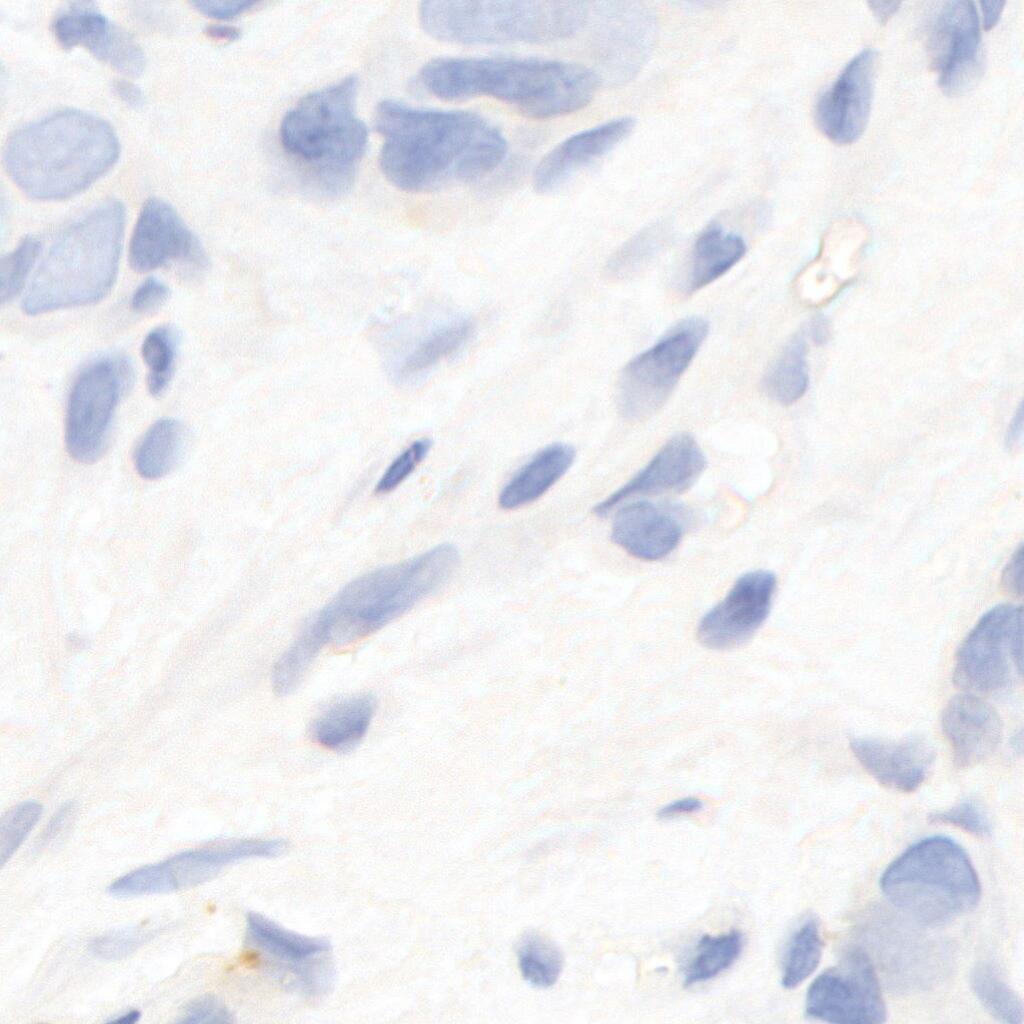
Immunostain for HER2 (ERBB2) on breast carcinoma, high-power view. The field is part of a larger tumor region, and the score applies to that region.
The region scores 0, which is negative. One field does not decide a patient's score, which is read over all tumor cells in the specimen.